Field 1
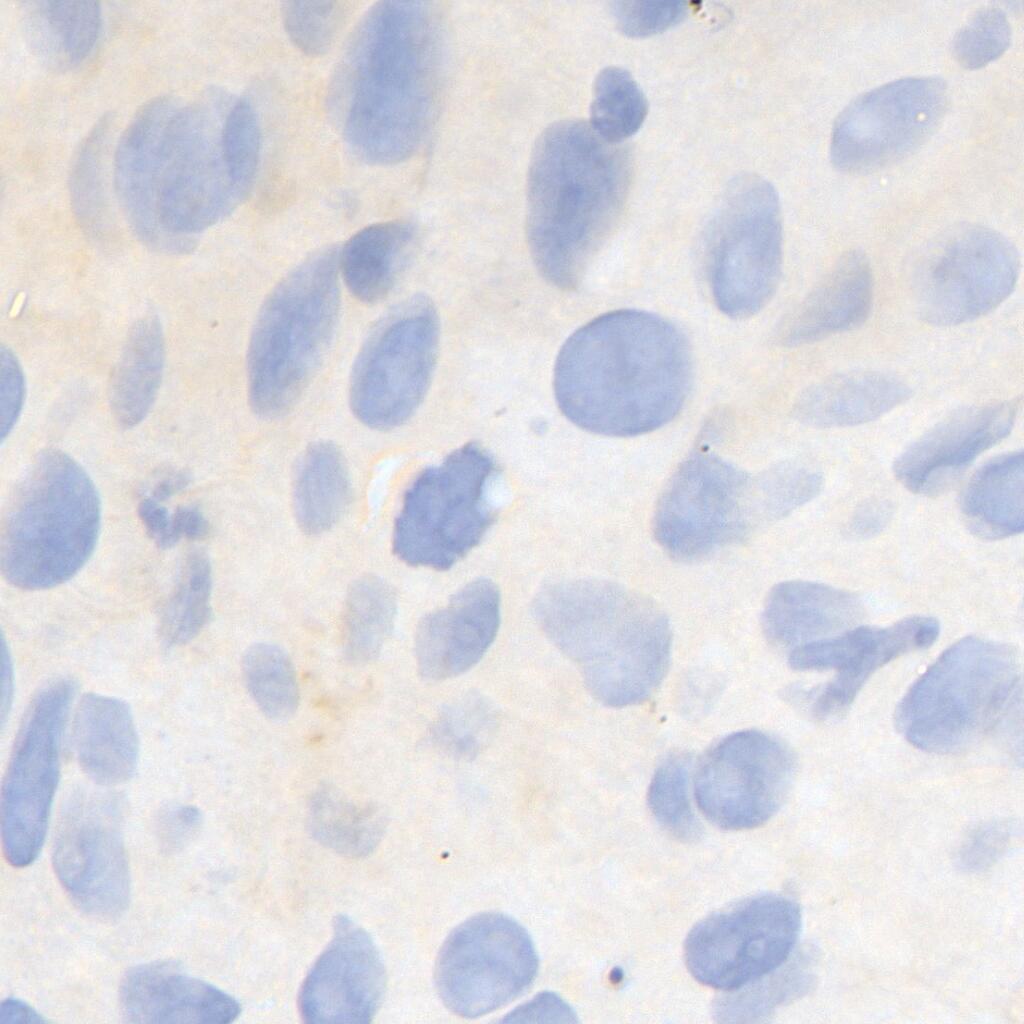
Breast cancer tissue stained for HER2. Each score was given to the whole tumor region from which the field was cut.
HER2 score of the region: 0, negative.
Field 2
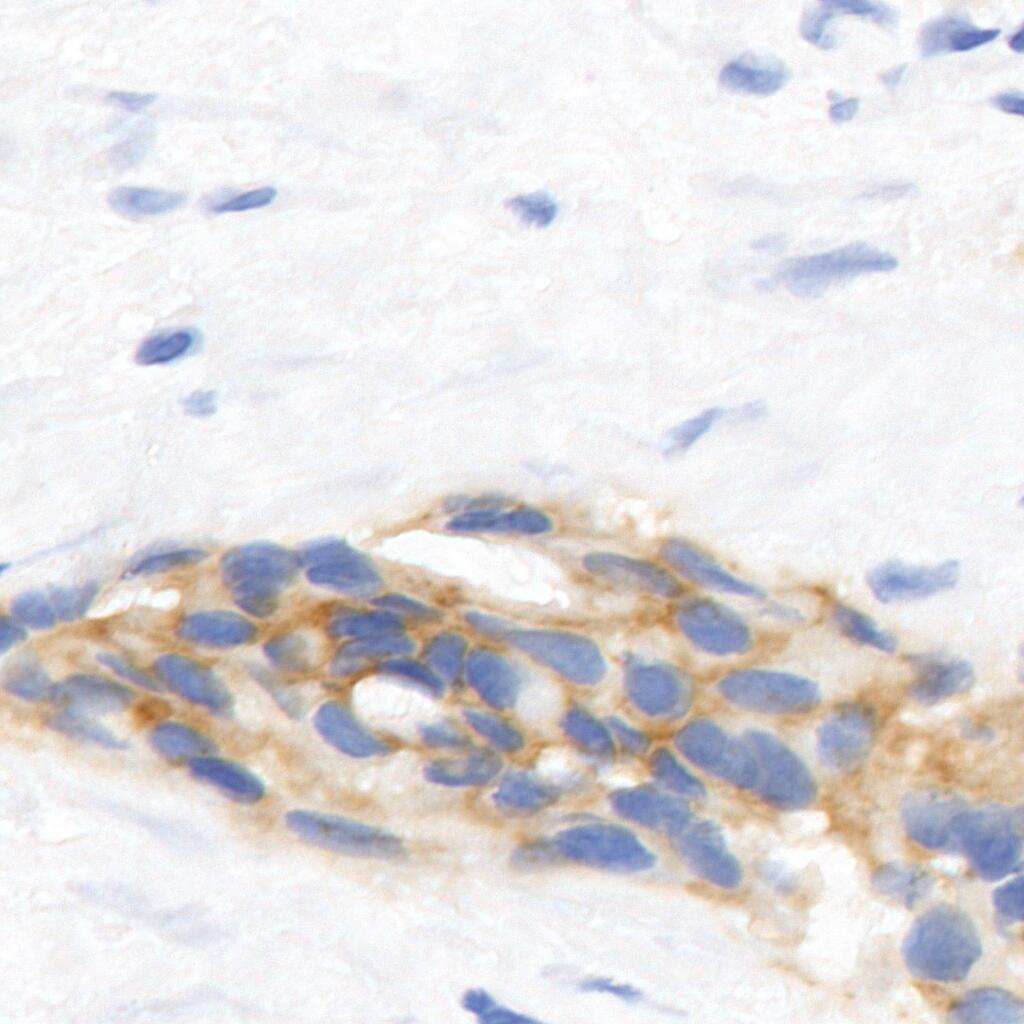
IHC score of the tumor region: 1+, negative. This score means faint or weak, incomplete membrane staining.
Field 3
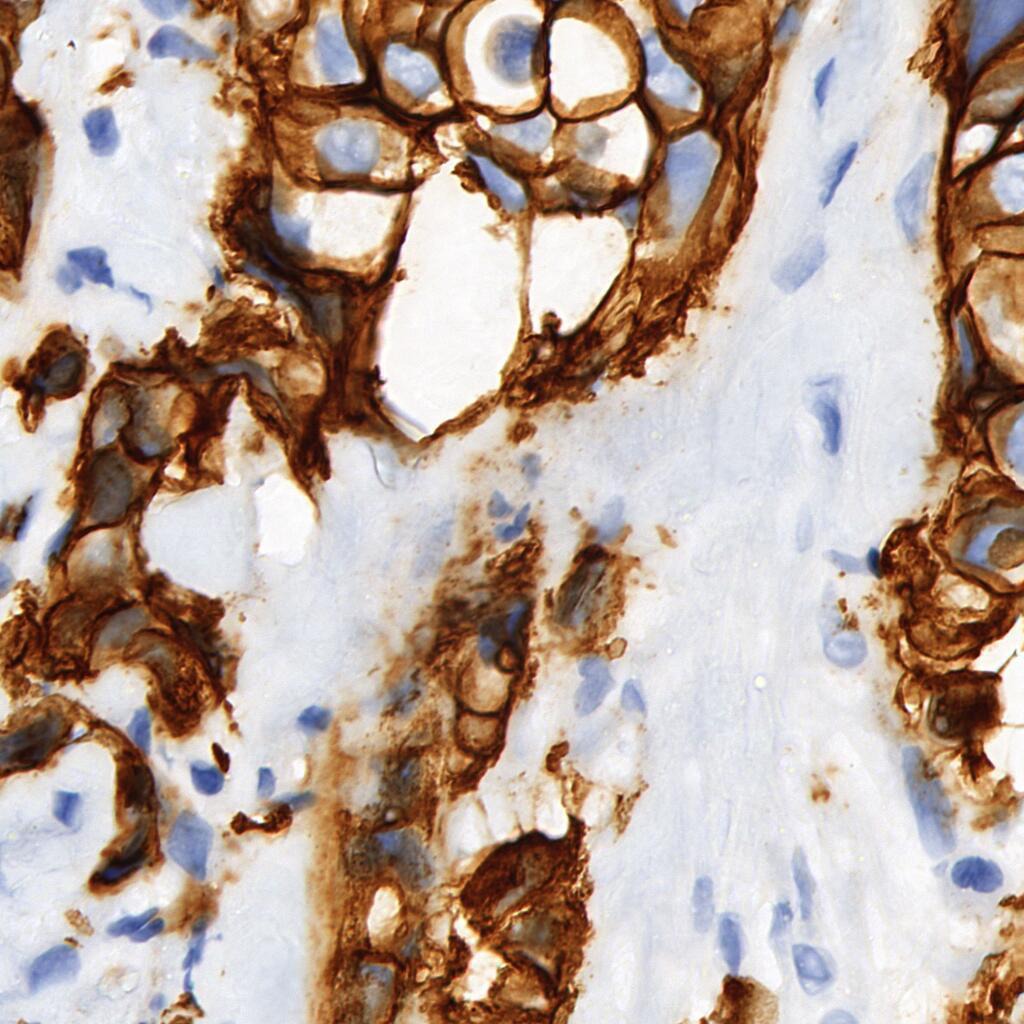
Region's HER2 IHC score: 3+, positive. This score means strong, complete circumferential membrane staining in more than 10% of tumor cells.
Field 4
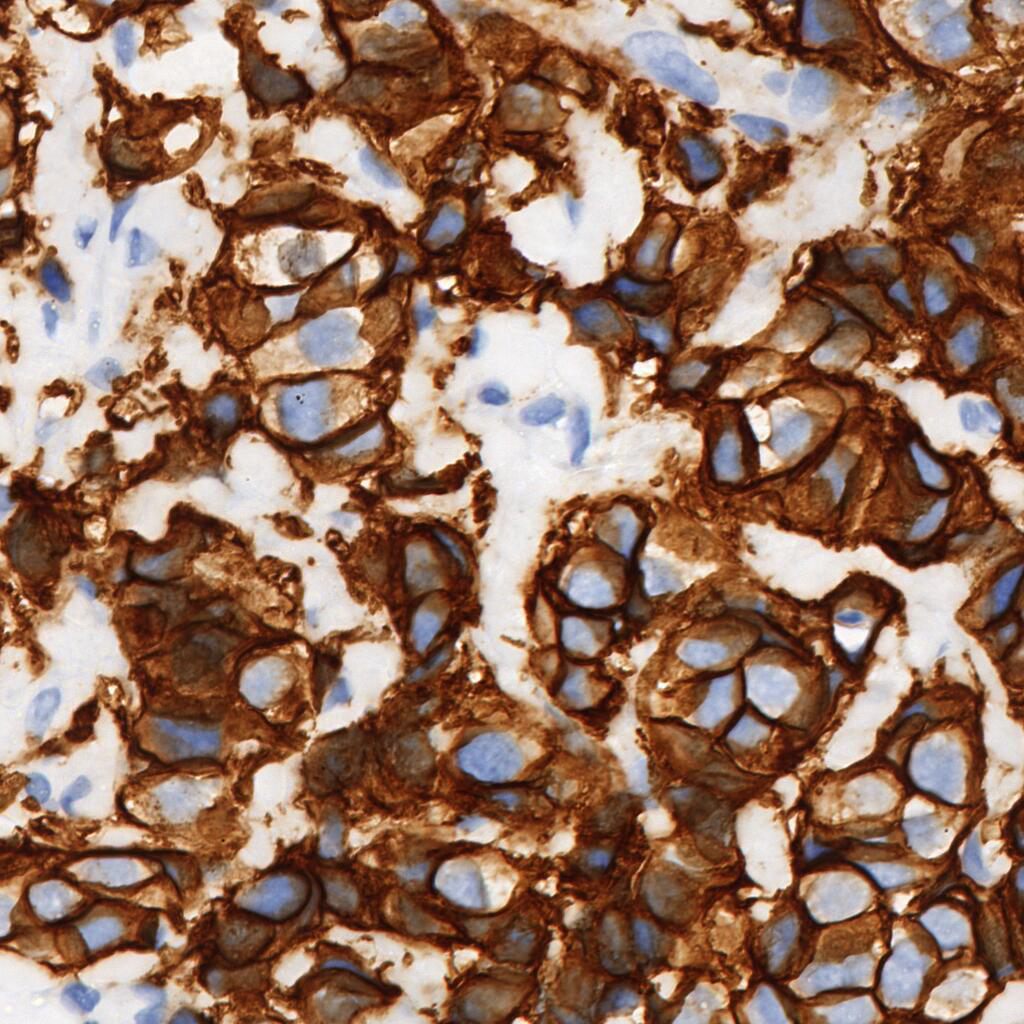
HER2 score of the region: 3+, positive.